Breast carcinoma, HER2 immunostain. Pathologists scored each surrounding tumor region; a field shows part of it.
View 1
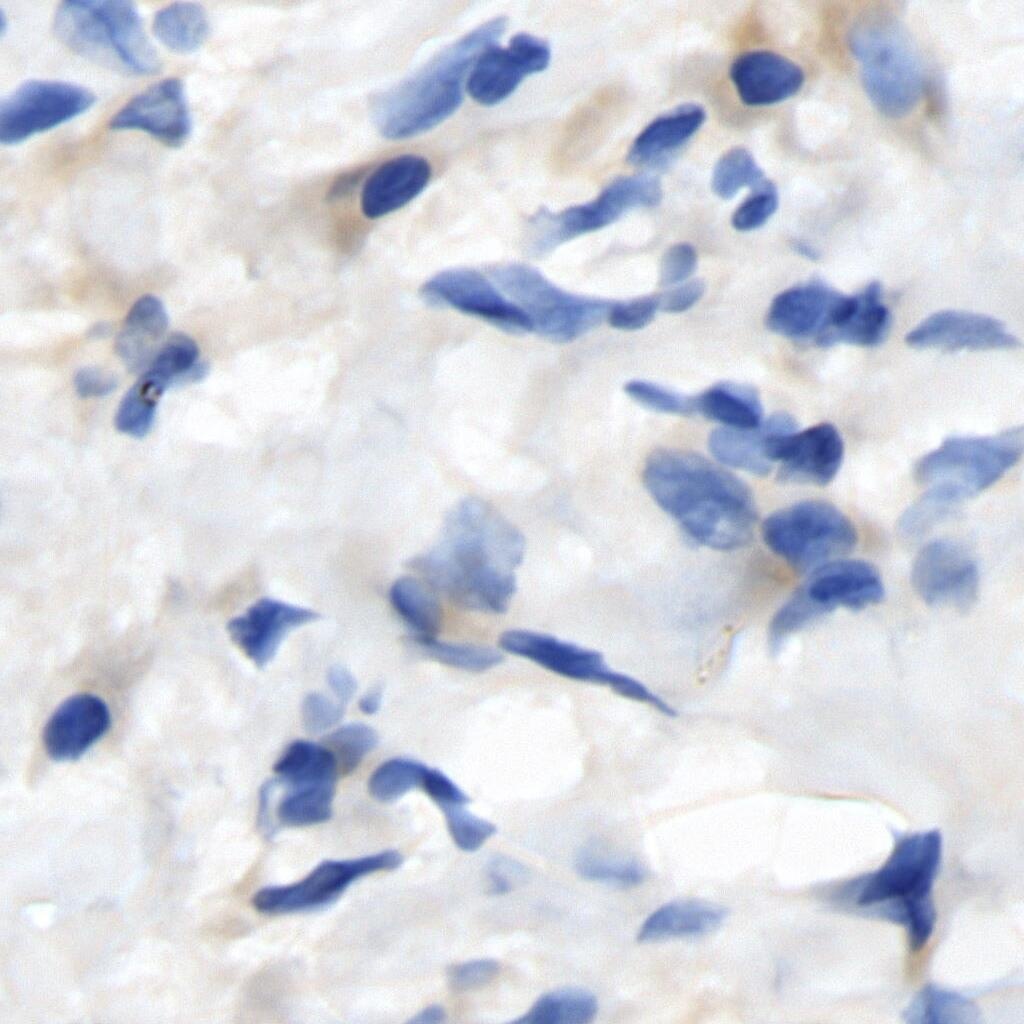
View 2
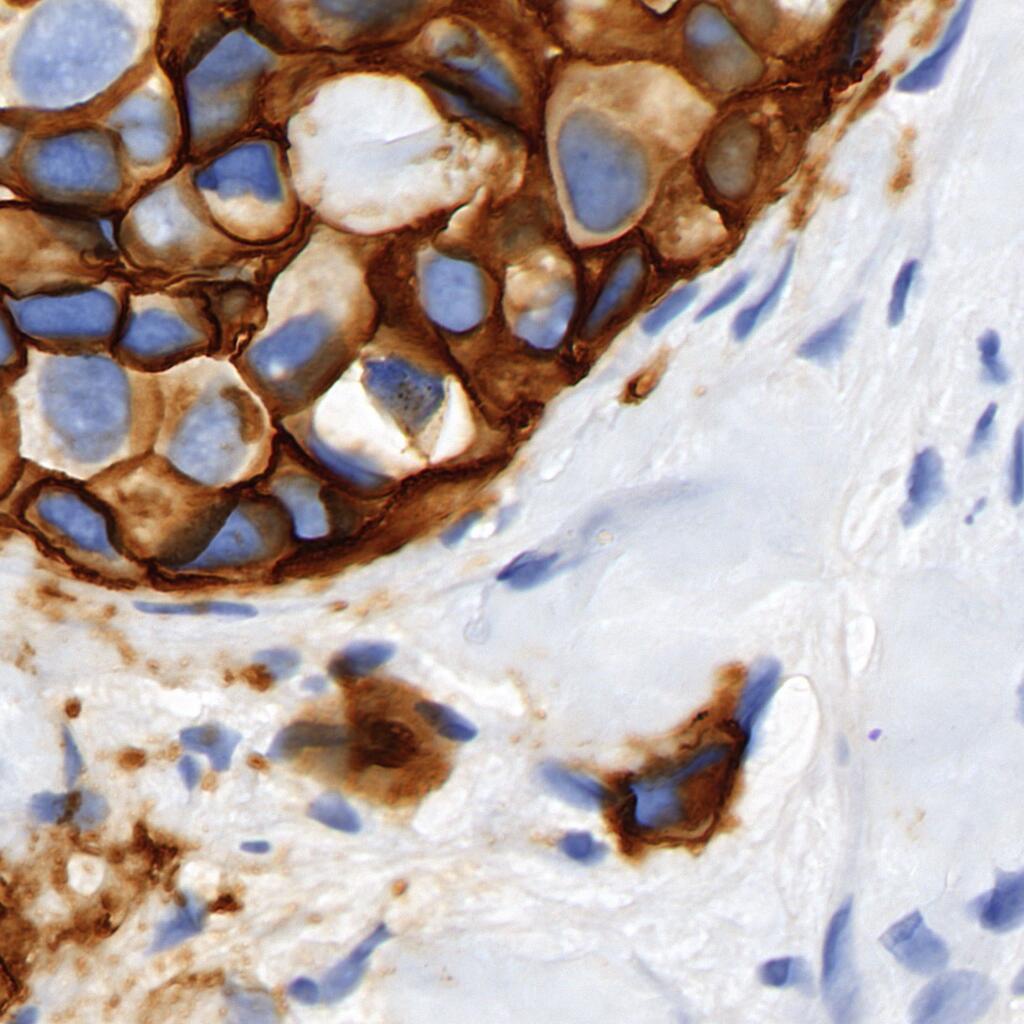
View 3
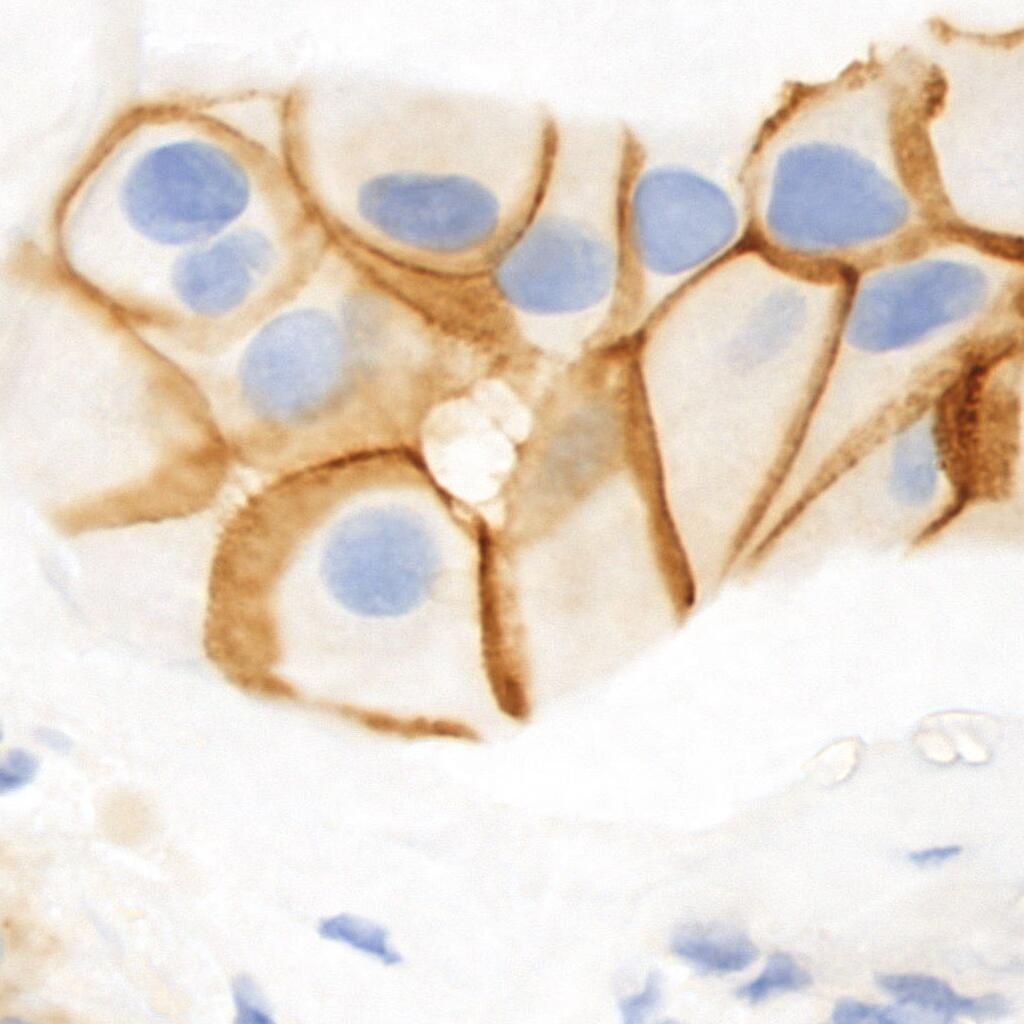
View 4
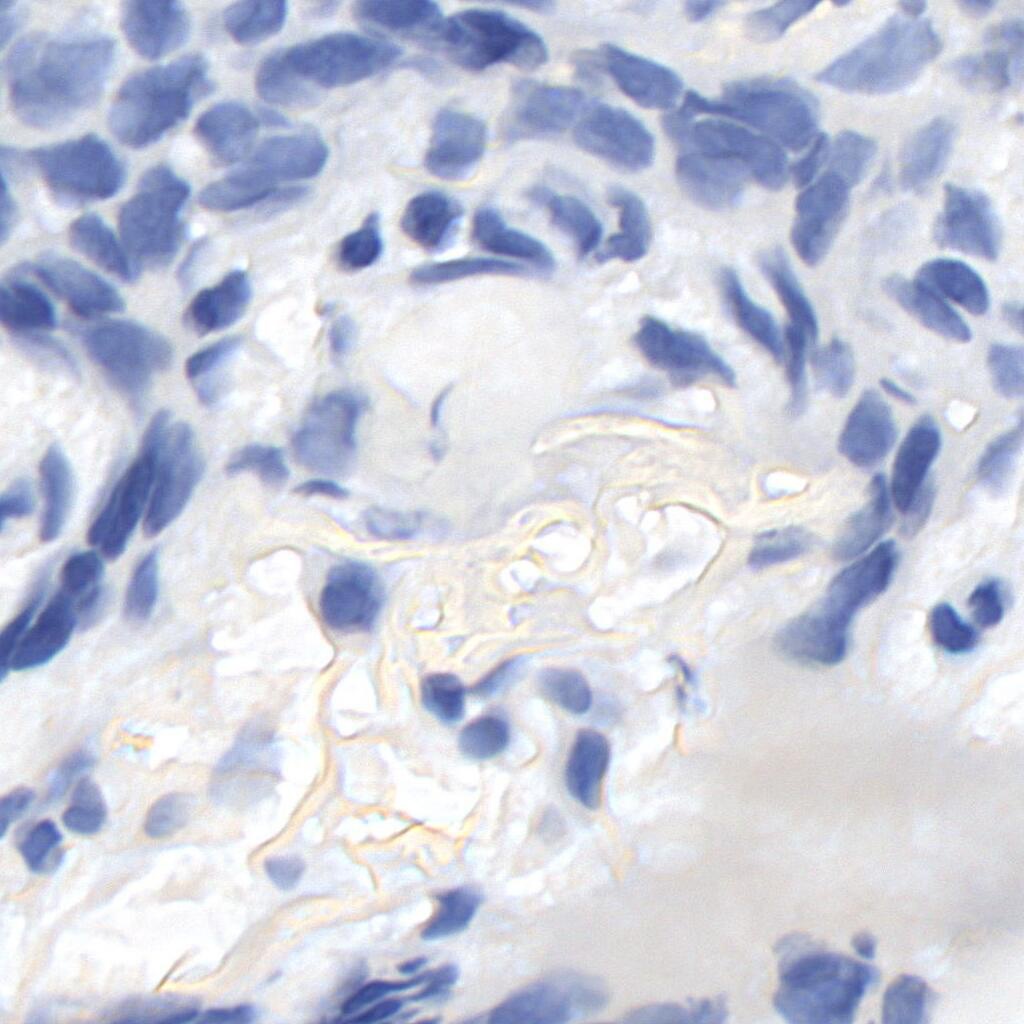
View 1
The region scores 0, which is negative.
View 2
Region's HER2 IHC score: 3+ (positive).
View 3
The region is equivocal for HER2 by immunohistochemistry (score 2+).
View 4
HER2 score of the region: 0 (negative).